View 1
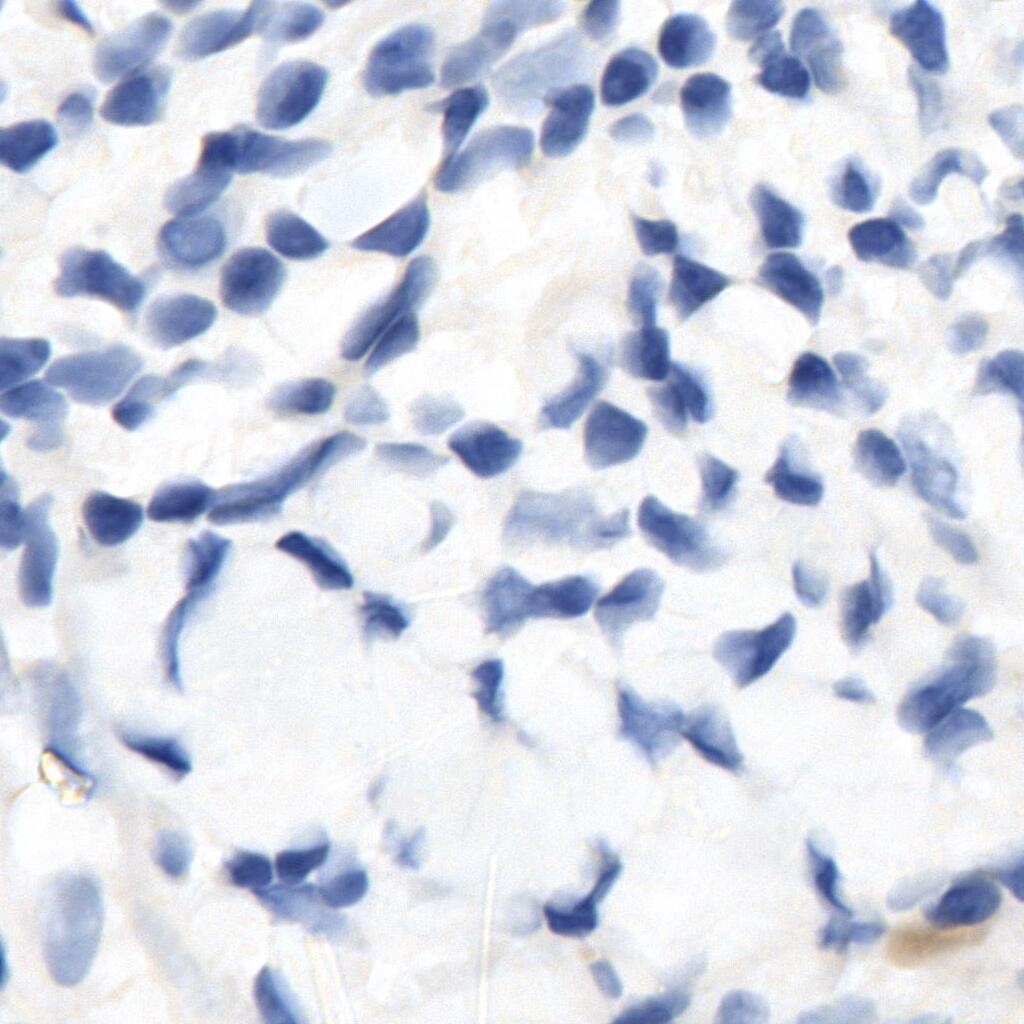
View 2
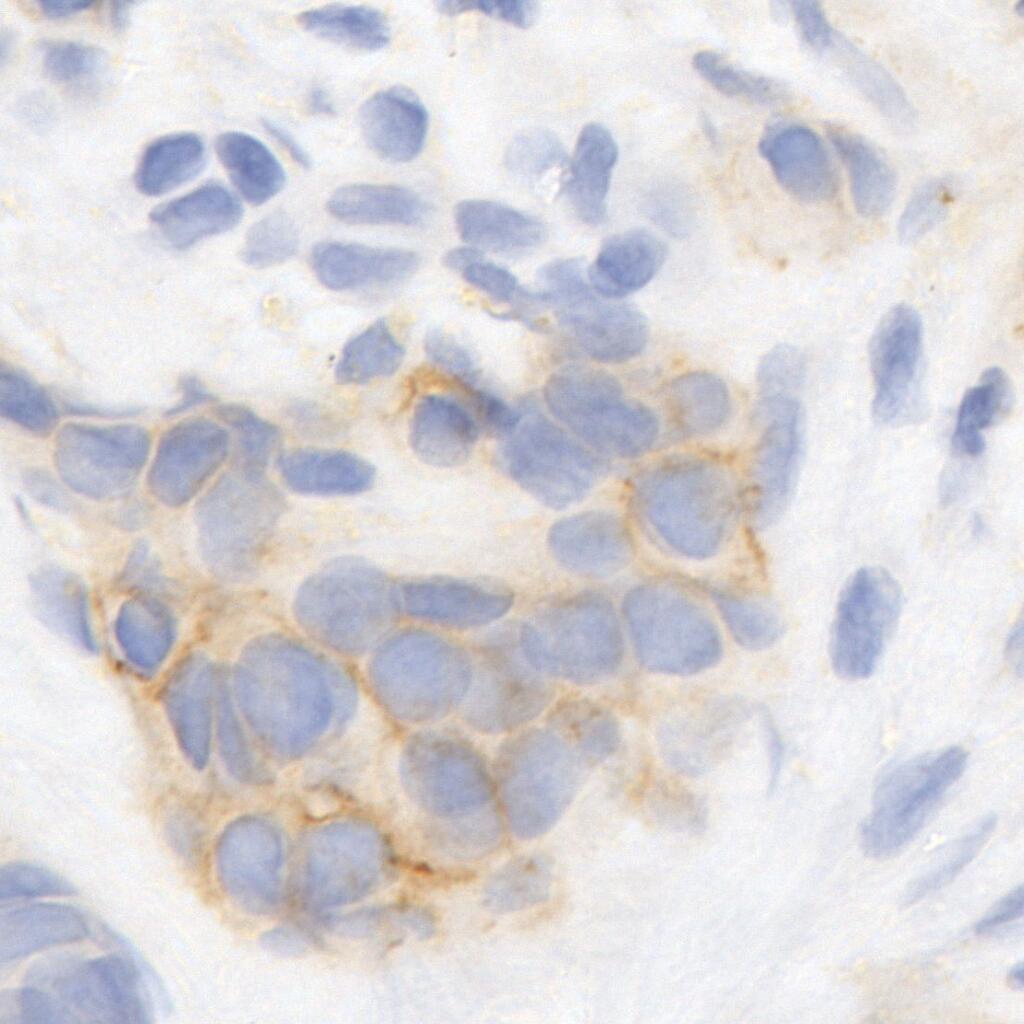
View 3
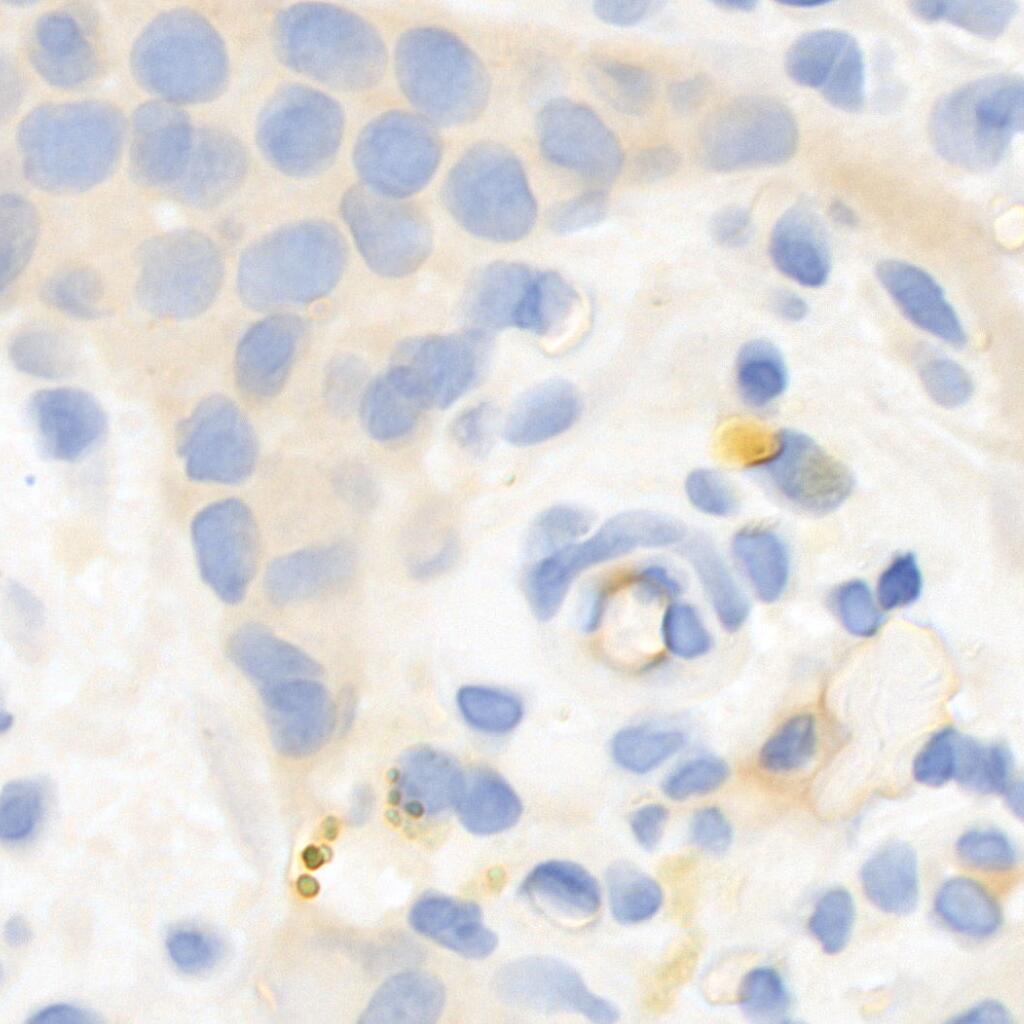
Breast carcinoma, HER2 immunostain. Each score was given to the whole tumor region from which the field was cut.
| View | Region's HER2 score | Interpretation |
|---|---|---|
| 1 | 0 | negative |
| 2 | 1+ | negative |
| 3 | 0 | negative |